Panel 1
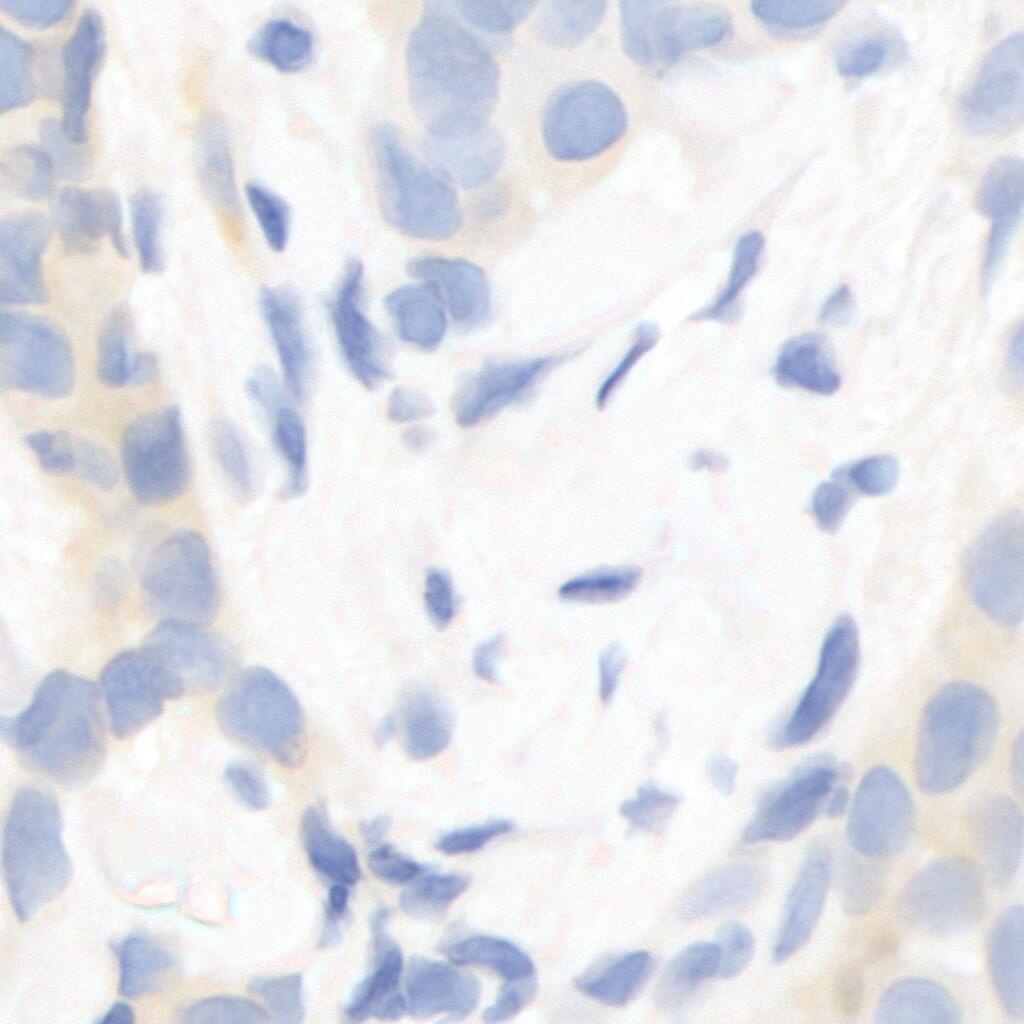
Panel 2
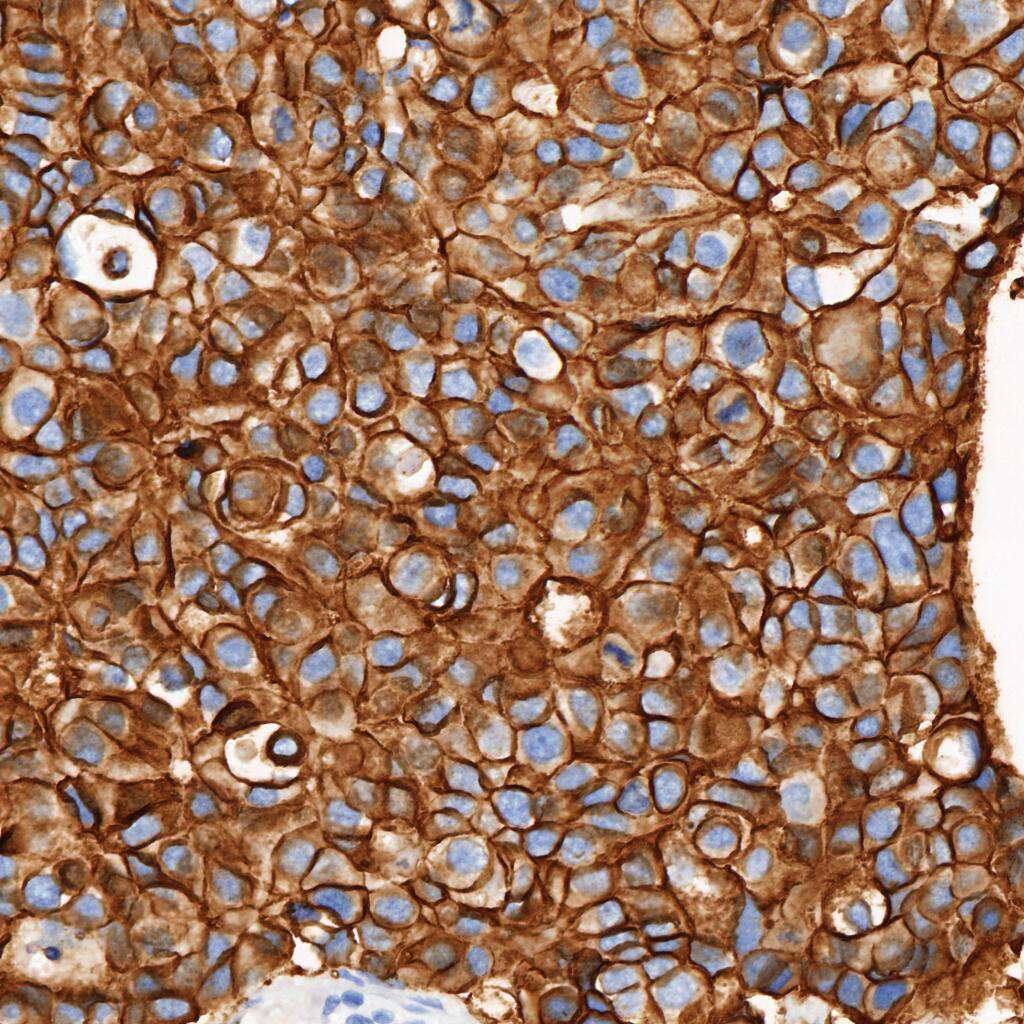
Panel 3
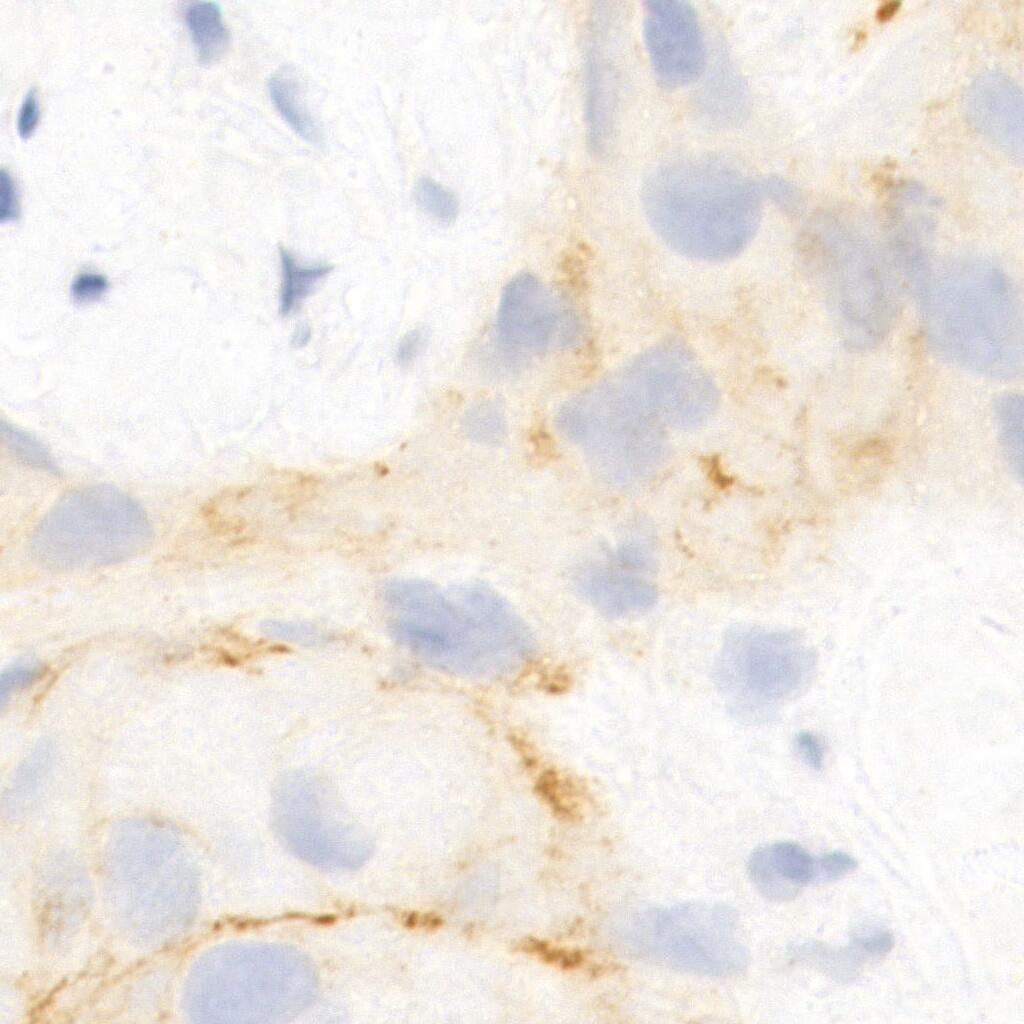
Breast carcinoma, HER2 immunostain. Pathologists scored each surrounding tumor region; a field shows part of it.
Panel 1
Region's HER2 IHC score: 0
Interpretation: negative
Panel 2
IHC score of the tumor region: 3+
Interpretation: positive
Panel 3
Region's HER2 IHC score: 1+
Interpretation: negative